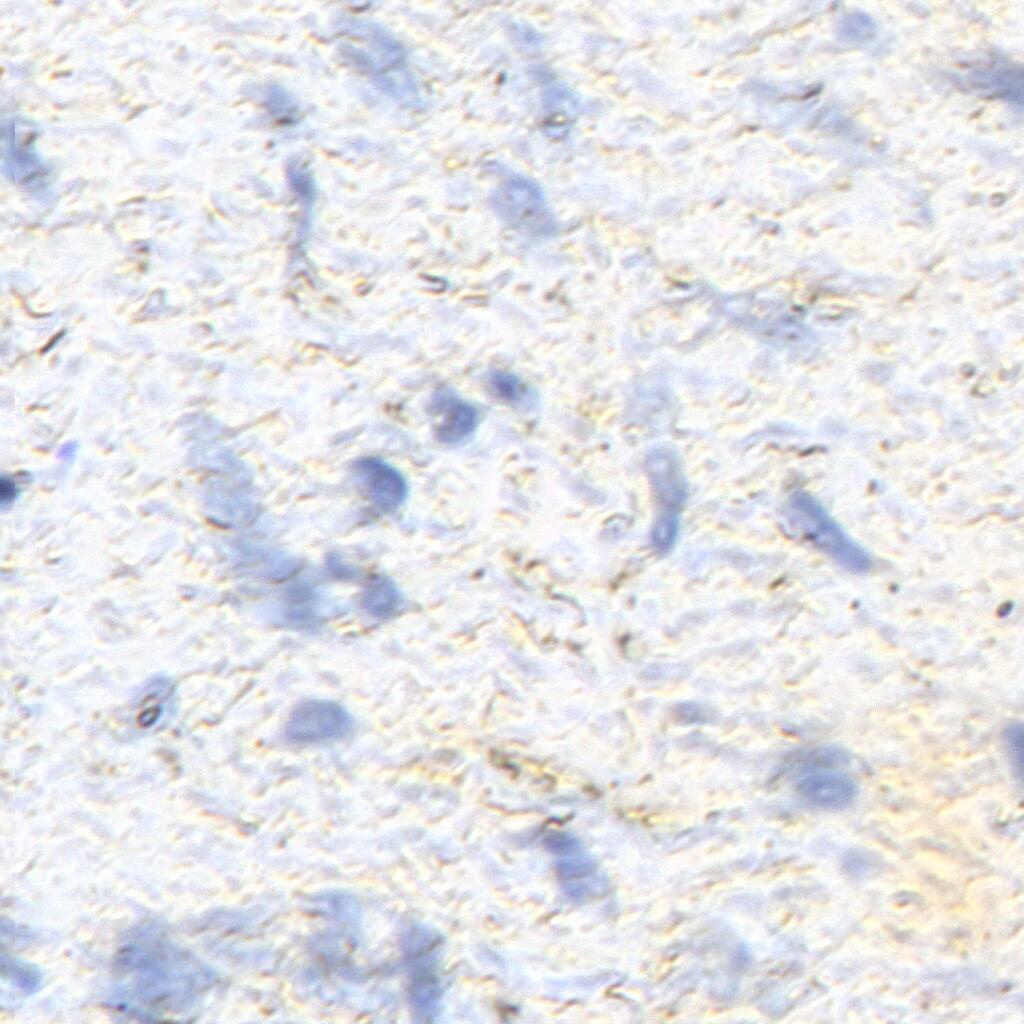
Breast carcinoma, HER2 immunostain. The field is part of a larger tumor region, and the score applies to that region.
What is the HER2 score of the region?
The region scores 0, which is negative.